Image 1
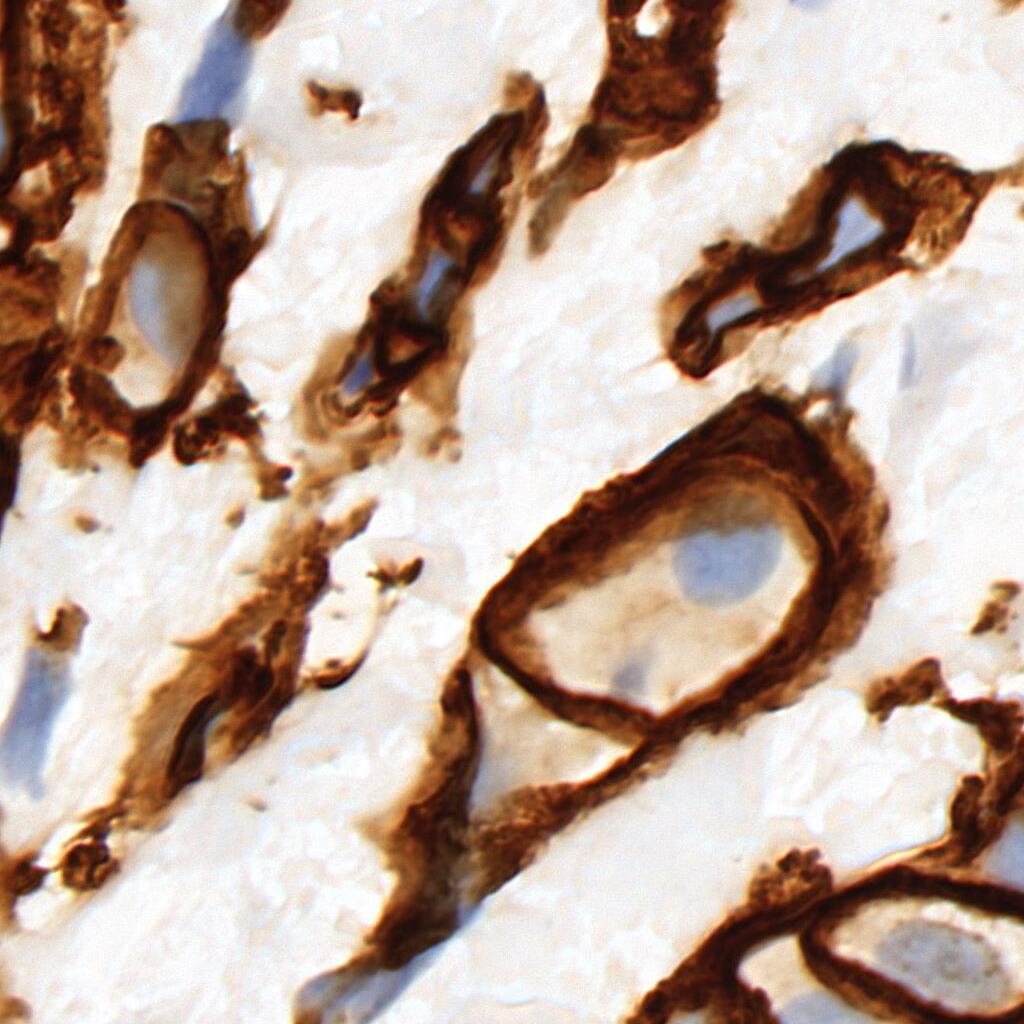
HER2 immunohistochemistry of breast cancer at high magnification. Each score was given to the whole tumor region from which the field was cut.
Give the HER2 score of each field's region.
The region is positive for HER2 by immunohistochemistry (score 3+).
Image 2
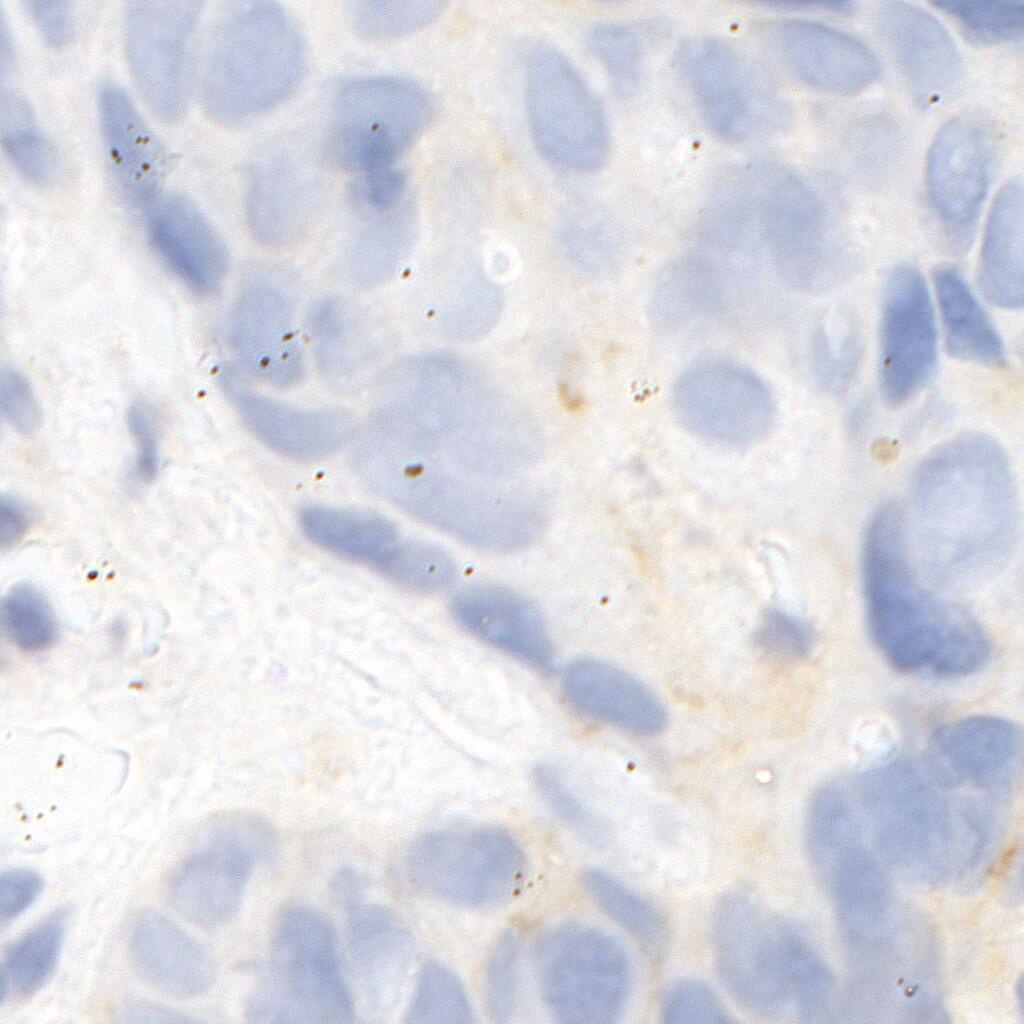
IHC score of the tumor region: 0 (negative).
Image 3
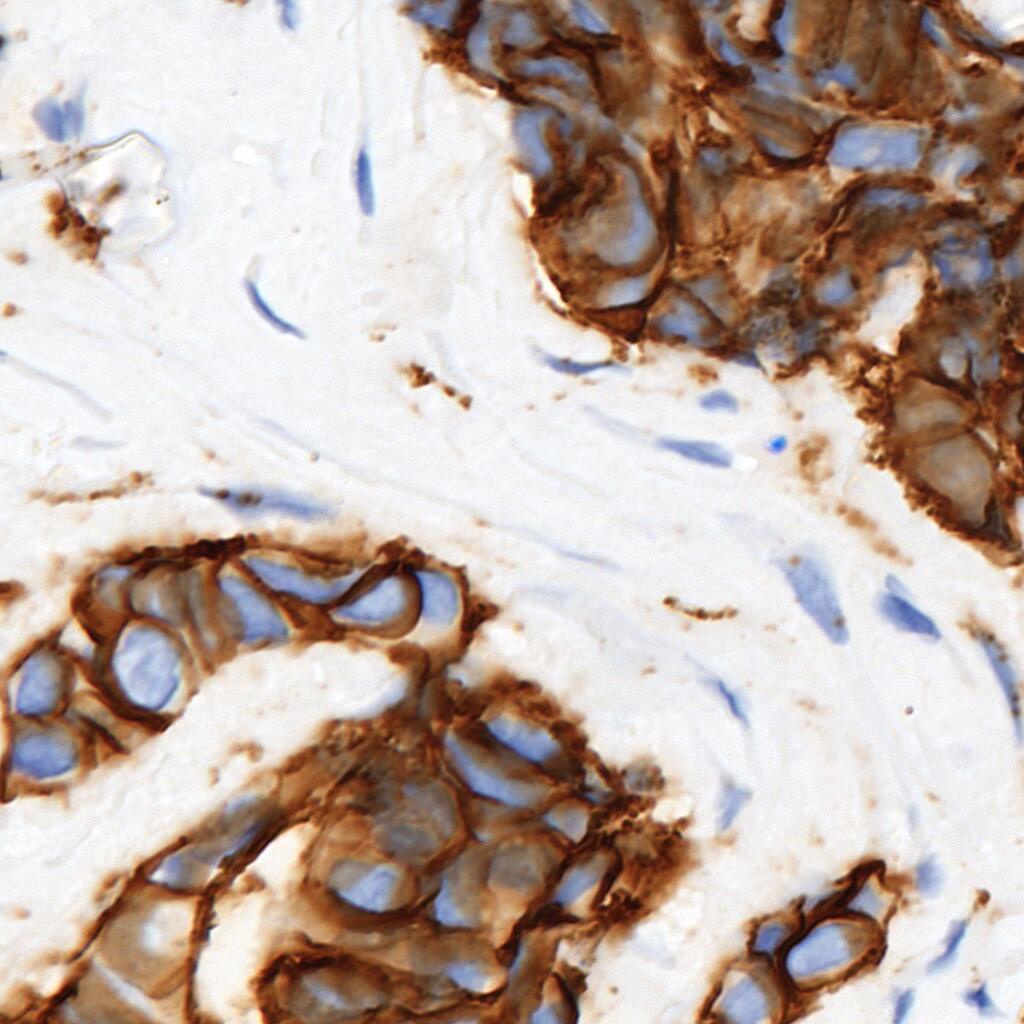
The region is positive for HER2 by immunohistochemistry (score 3+).
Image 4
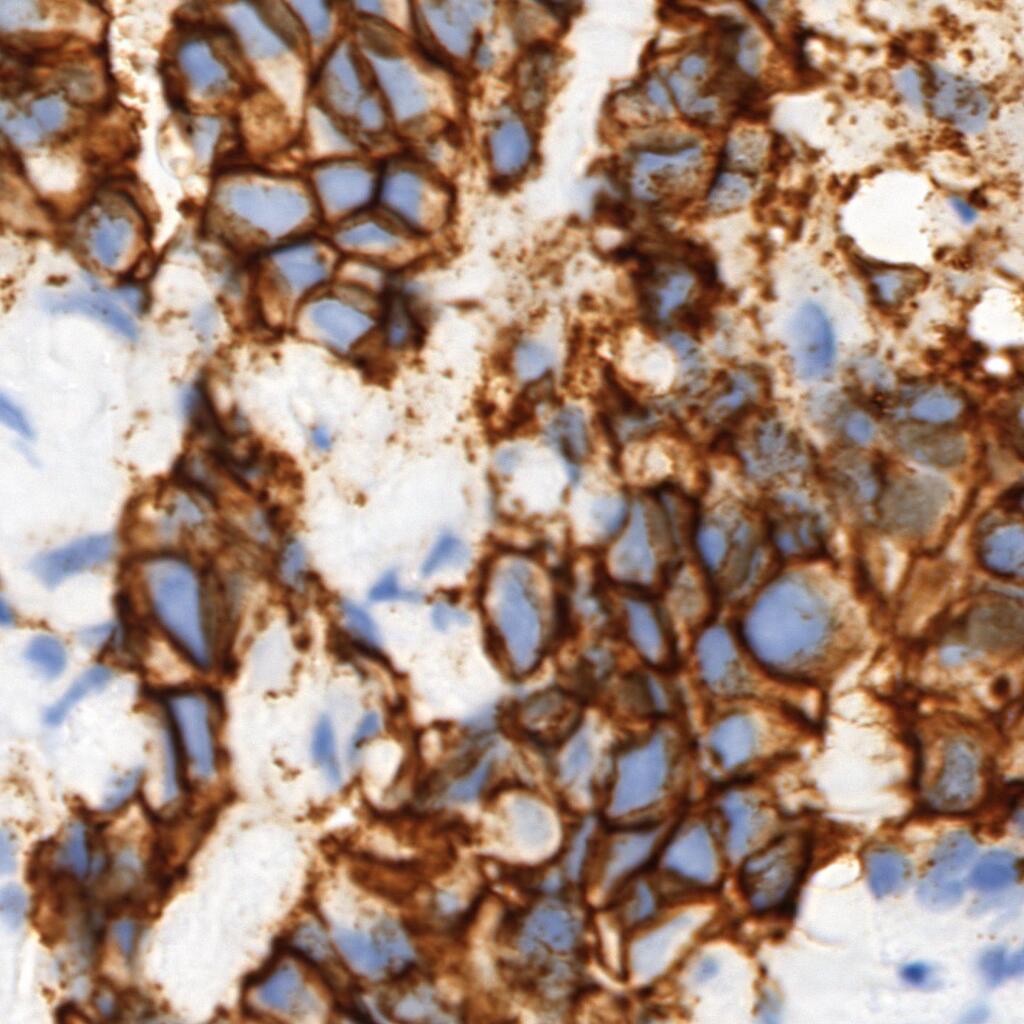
Region's HER2 IHC score: 3+ (positive).